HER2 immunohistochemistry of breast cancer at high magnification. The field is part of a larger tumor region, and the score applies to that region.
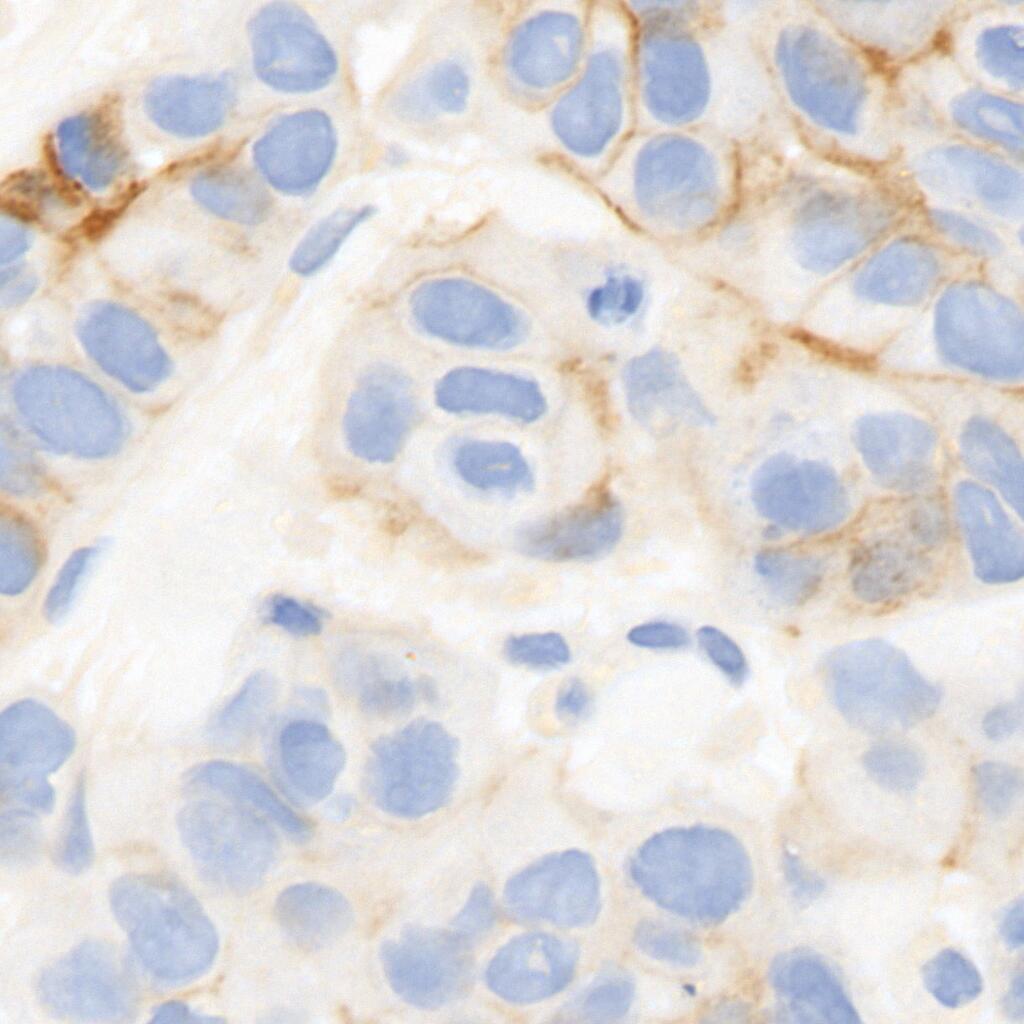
IHC score of the tumor region: 1+, negative. A patient's HER2 score is read over the whole tumor, not one field.